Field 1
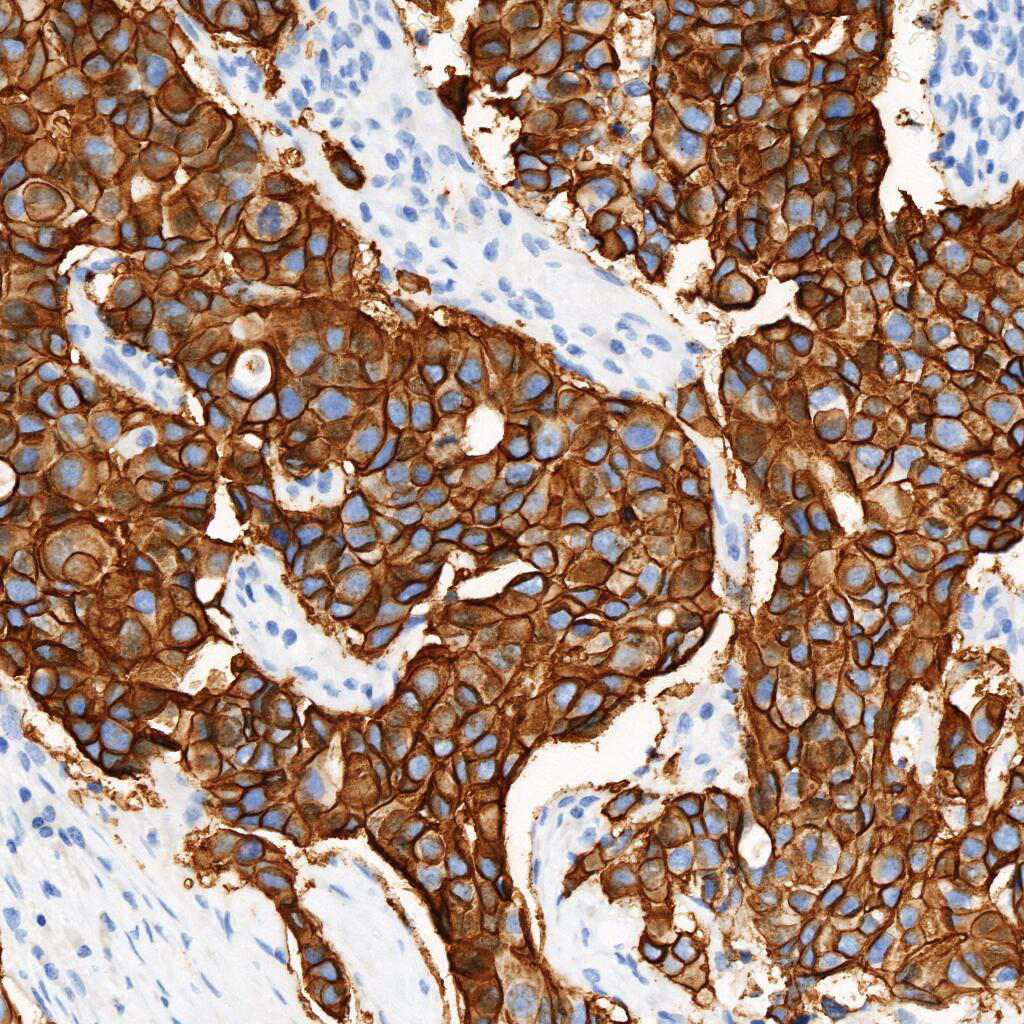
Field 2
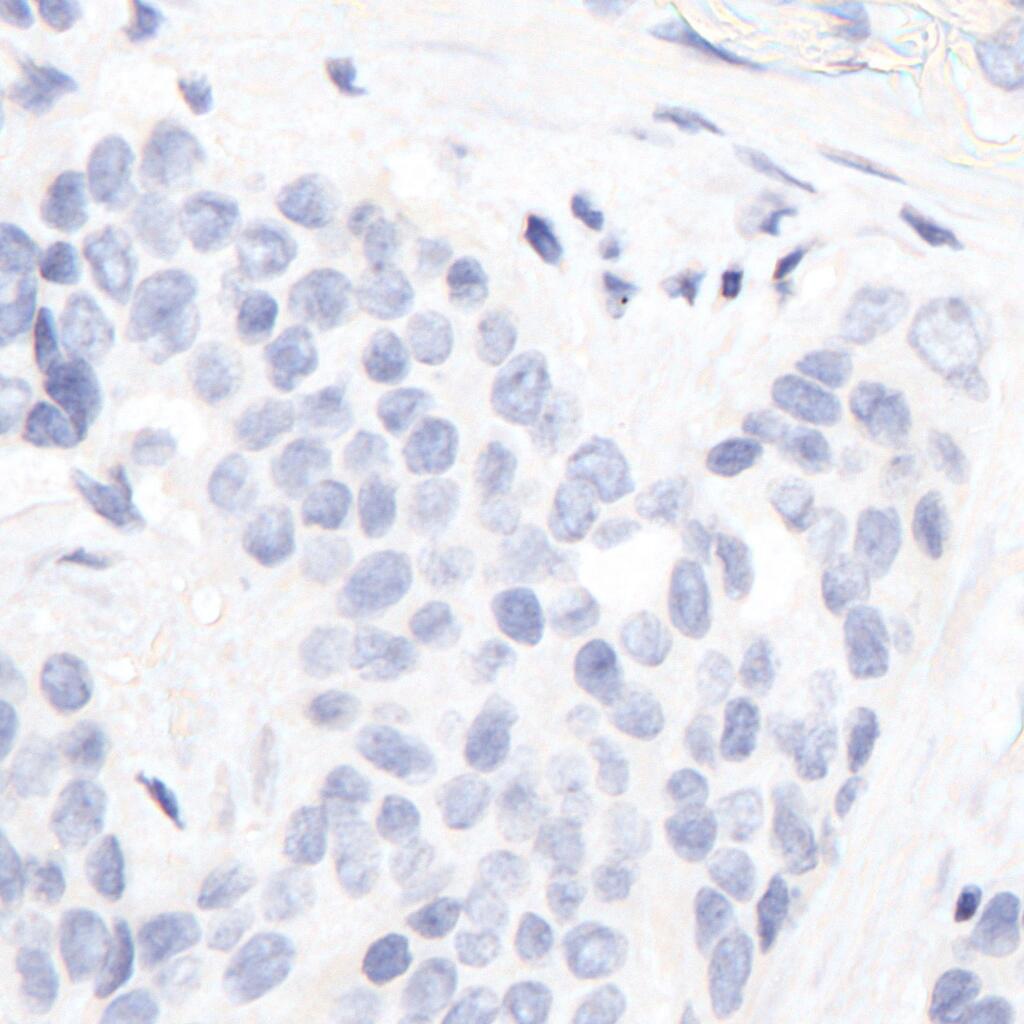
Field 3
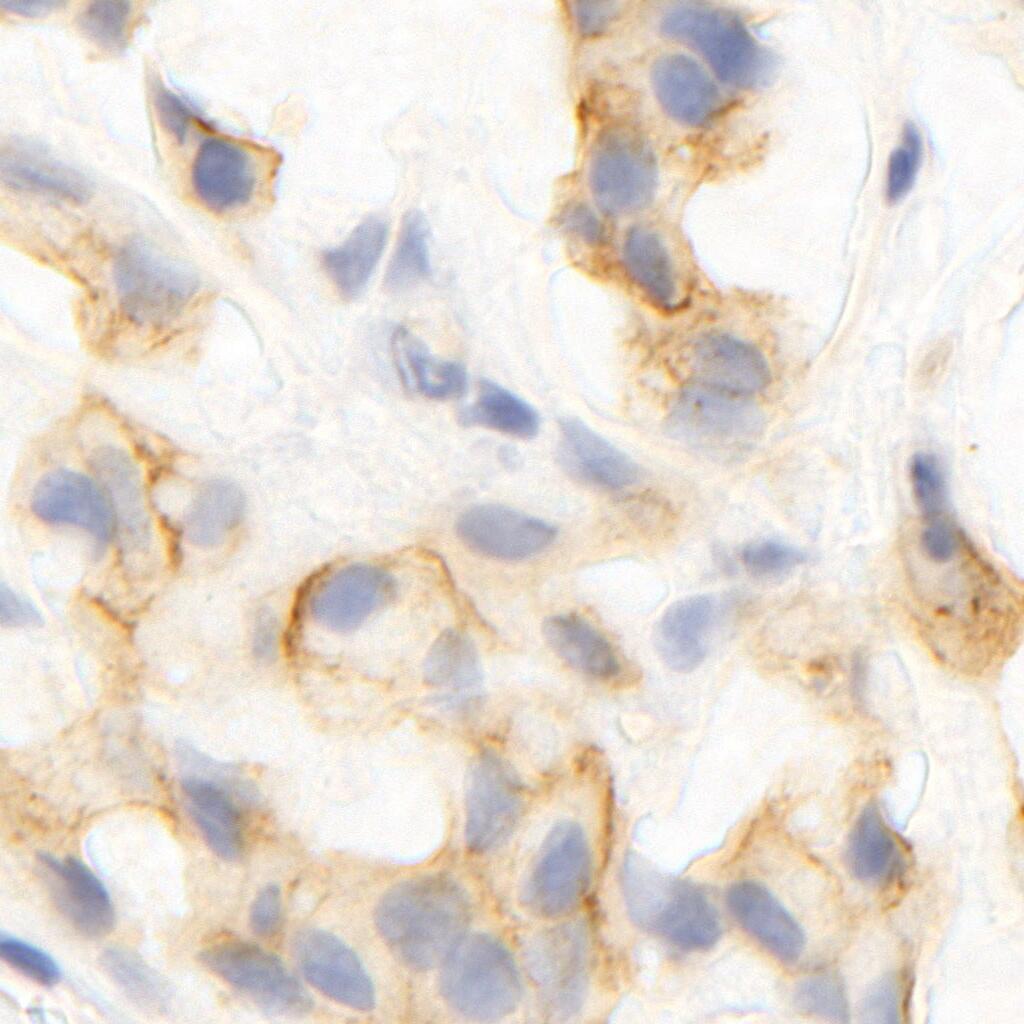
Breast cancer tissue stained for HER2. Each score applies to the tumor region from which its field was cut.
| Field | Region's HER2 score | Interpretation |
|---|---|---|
| 1 | 3+ | positive |
| 2 | 0 | negative |
| 3 | 1+ | negative |